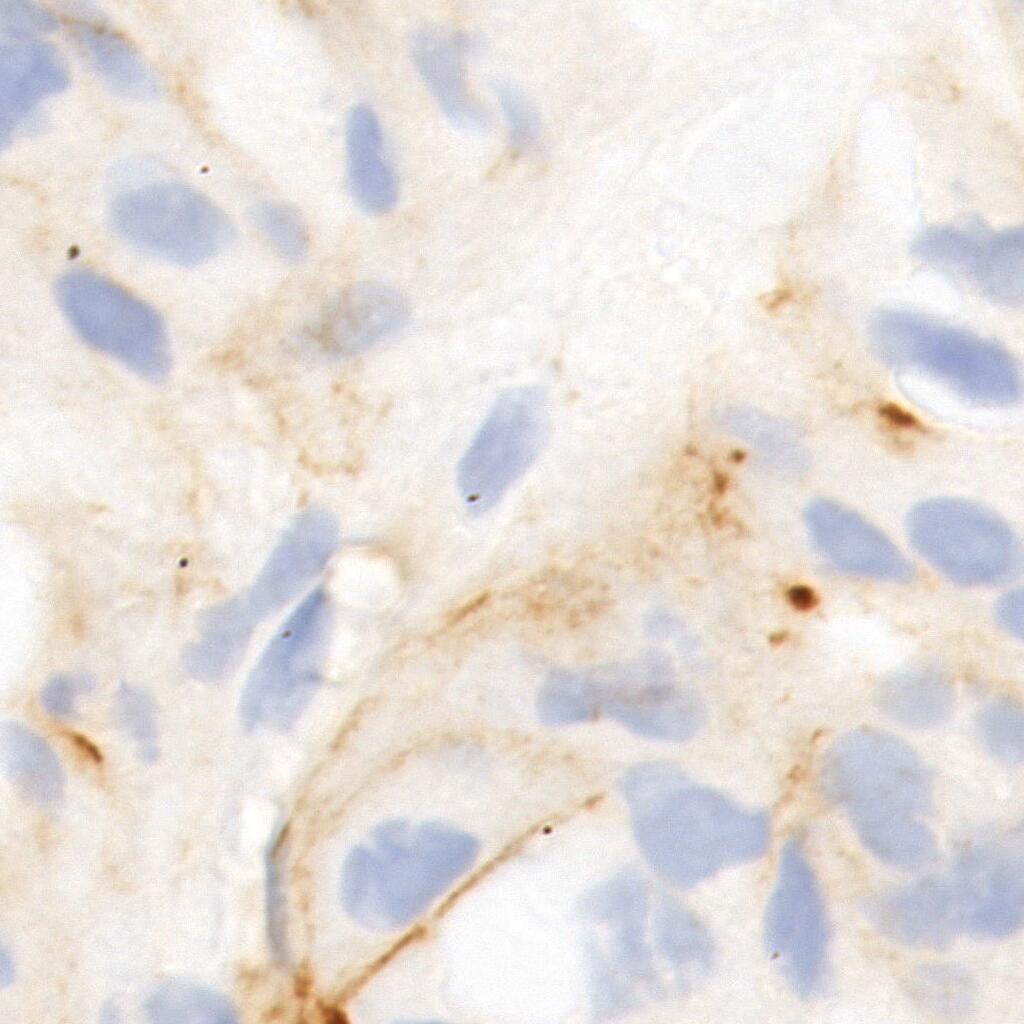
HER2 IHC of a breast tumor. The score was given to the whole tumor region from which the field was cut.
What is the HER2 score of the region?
HER2 score of the region: 1+ (negative).